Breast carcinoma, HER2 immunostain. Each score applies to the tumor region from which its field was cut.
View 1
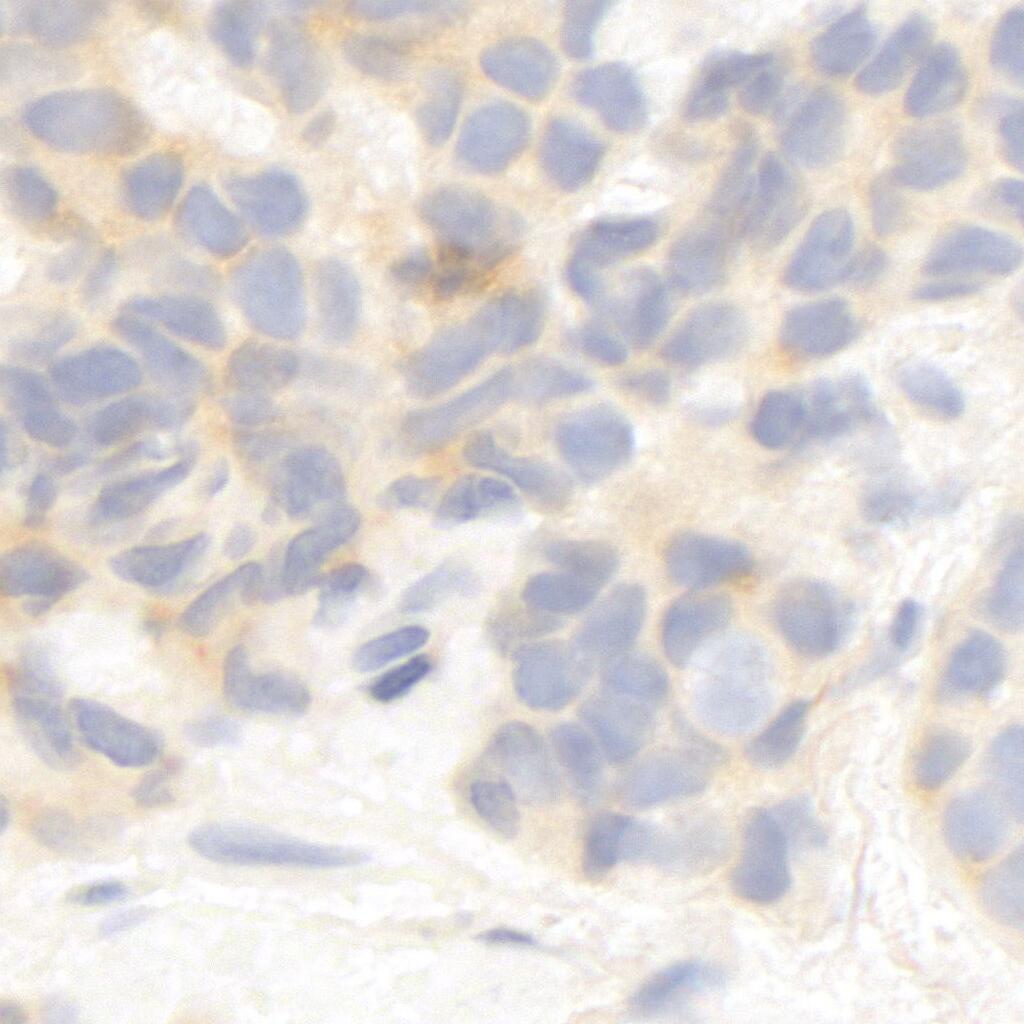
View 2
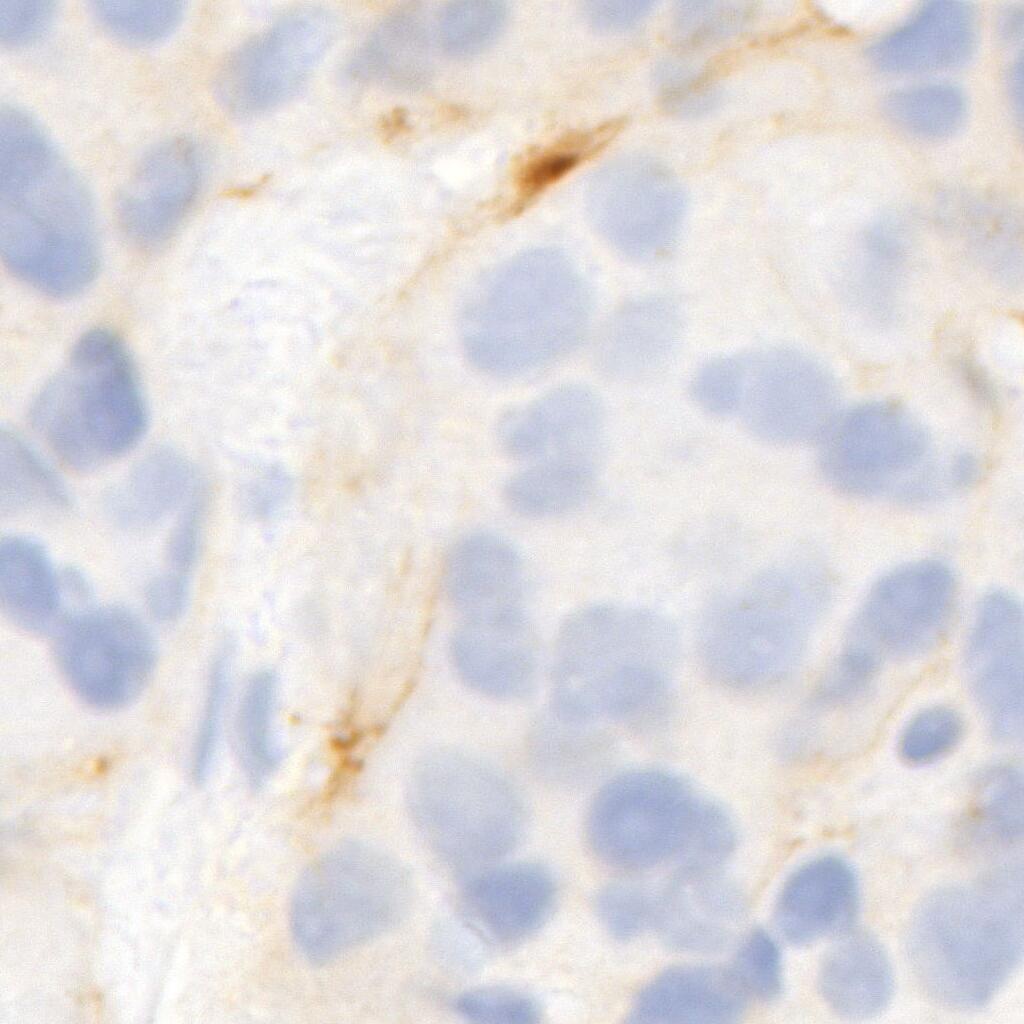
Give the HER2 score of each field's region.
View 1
The region is negative for HER2 by immunohistochemistry (score 0).
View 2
The region scores 1+, which is negative.